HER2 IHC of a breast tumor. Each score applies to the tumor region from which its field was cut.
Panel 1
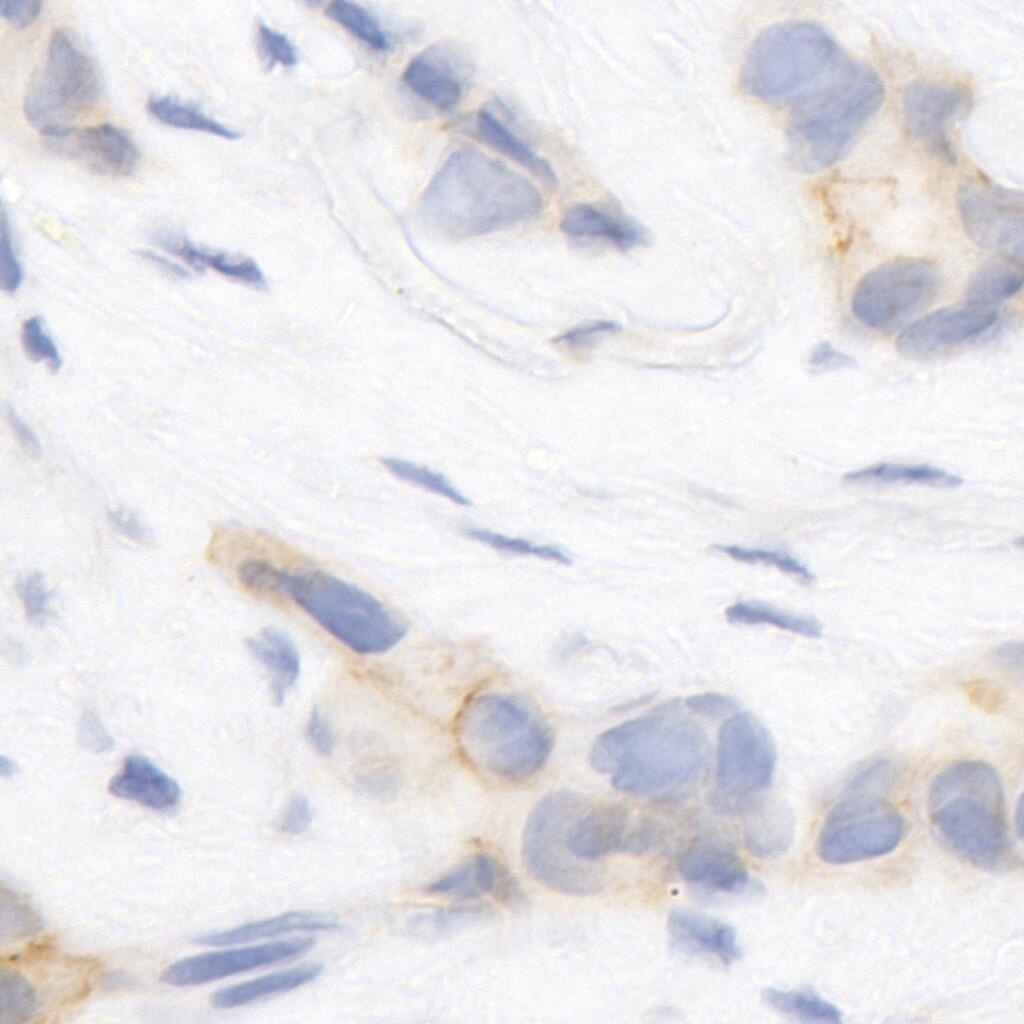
The region scores 1+, a score defined as faint or weak, incomplete membrane staining. The result is negative. One field does not decide a patient's score, which is read over all tumor cells in the specimen.
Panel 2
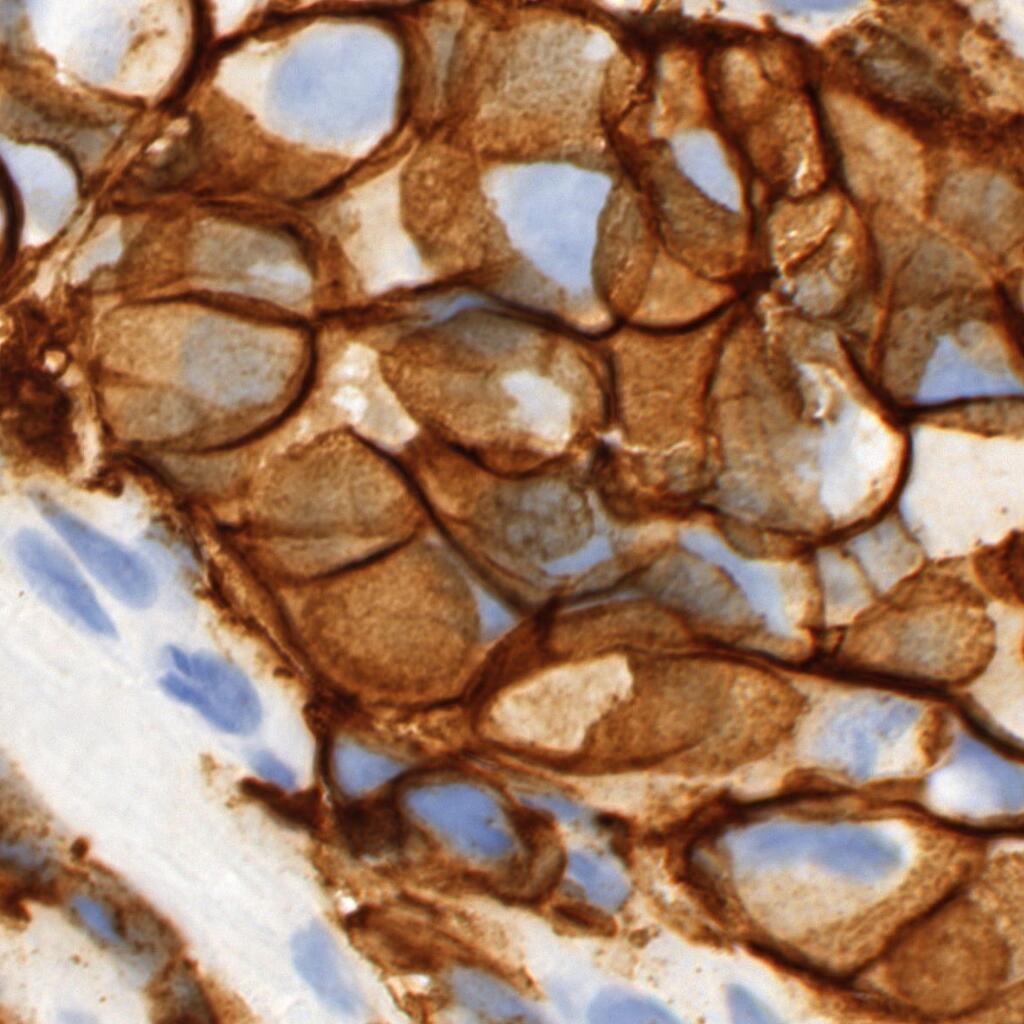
The region scores 3+, which is positive.
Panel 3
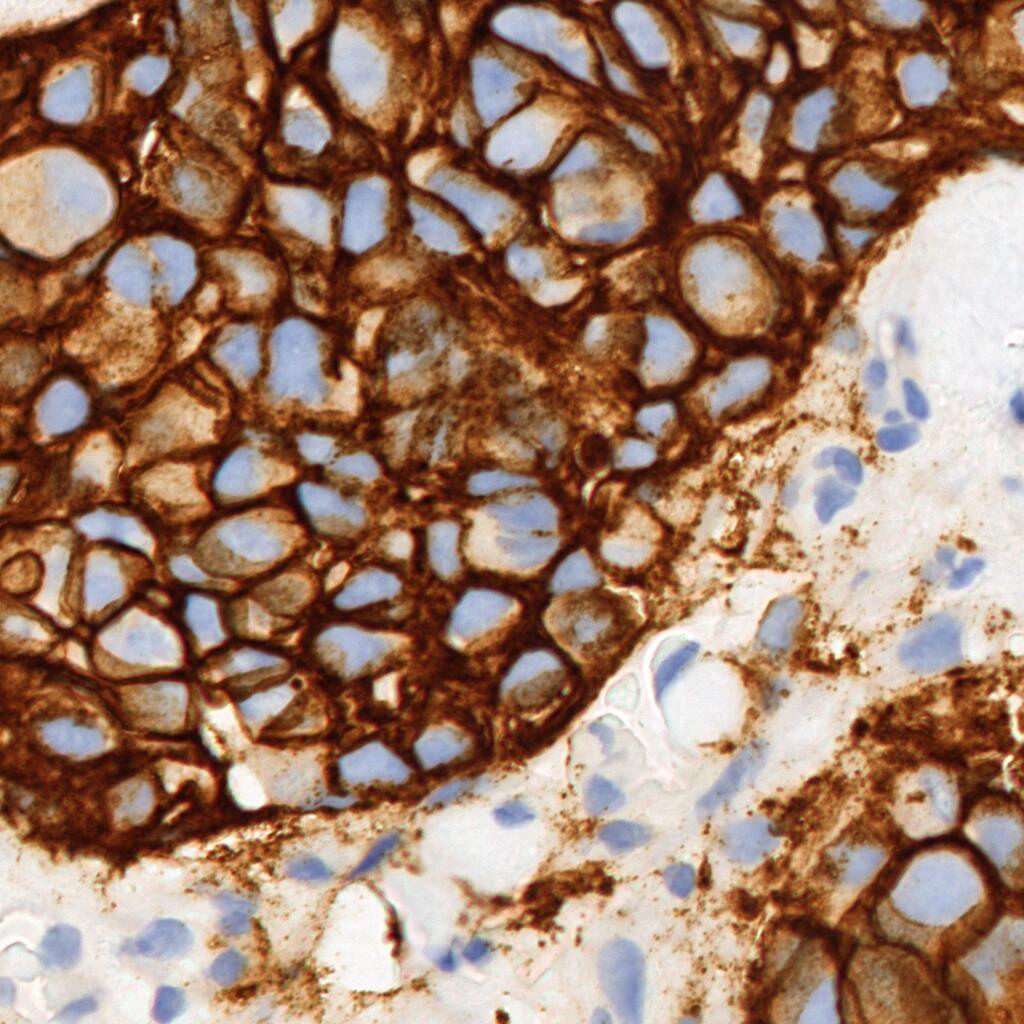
IHC score of the tumor region: 3+, positive. This score means intense, complete circumferential membrane staining in over 10% of tumor cells.